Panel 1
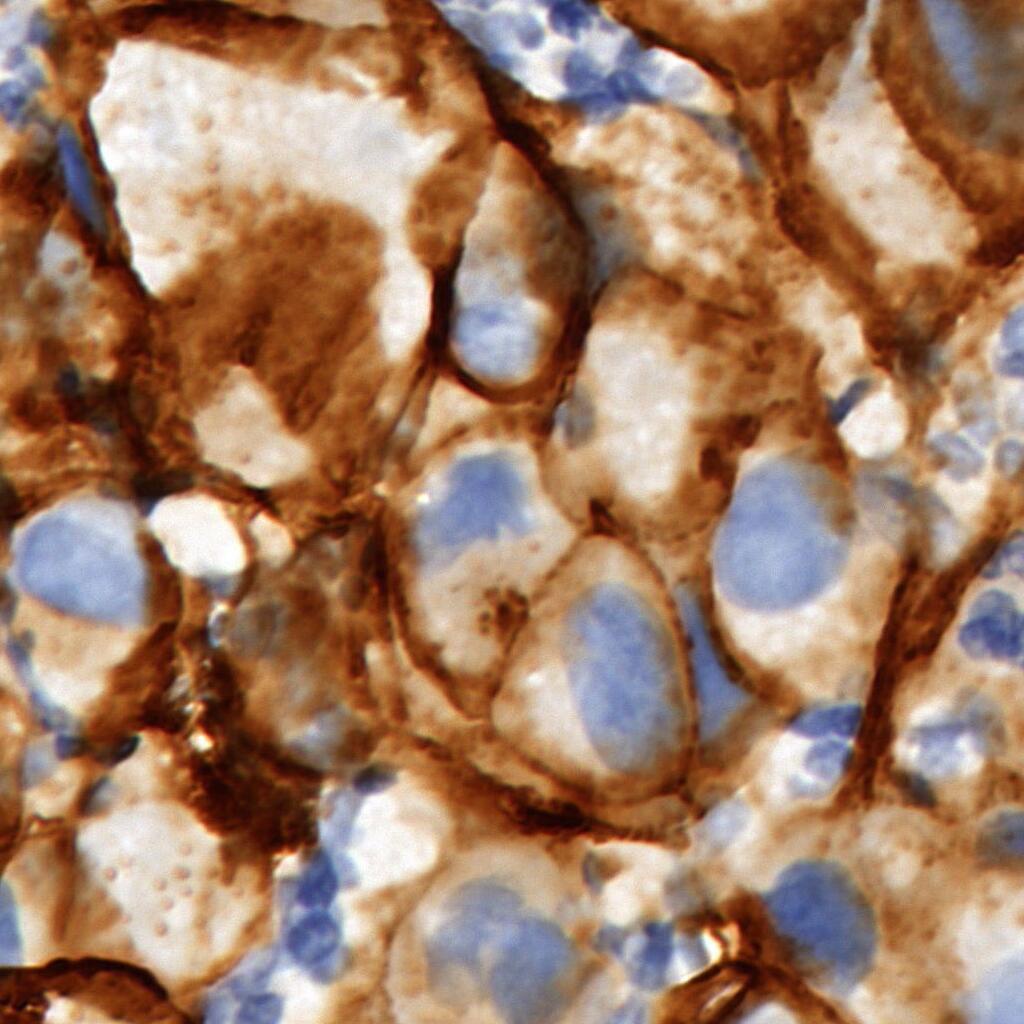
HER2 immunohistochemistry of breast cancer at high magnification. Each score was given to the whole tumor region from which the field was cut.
The region scores 3+, which is positive.
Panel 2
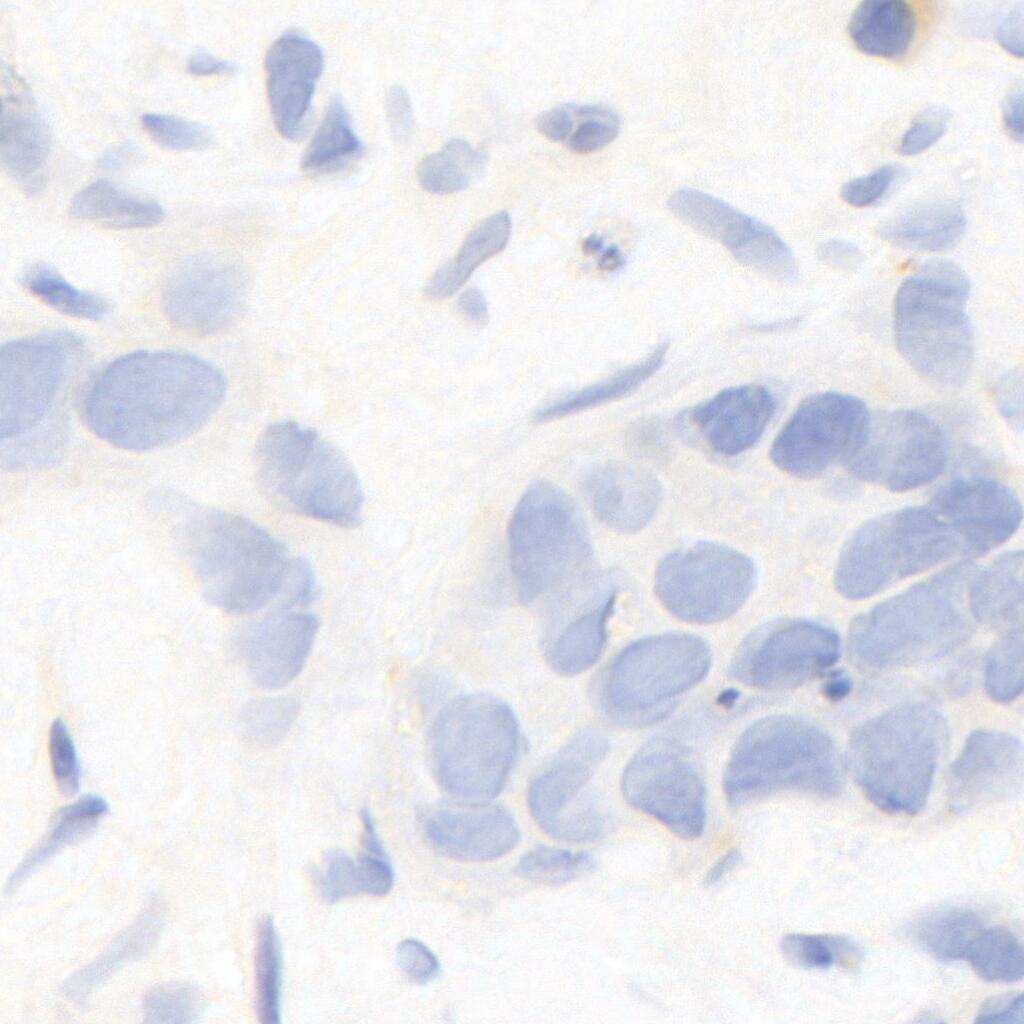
The region is negative for HER2 by immunohistochemistry (score 0).
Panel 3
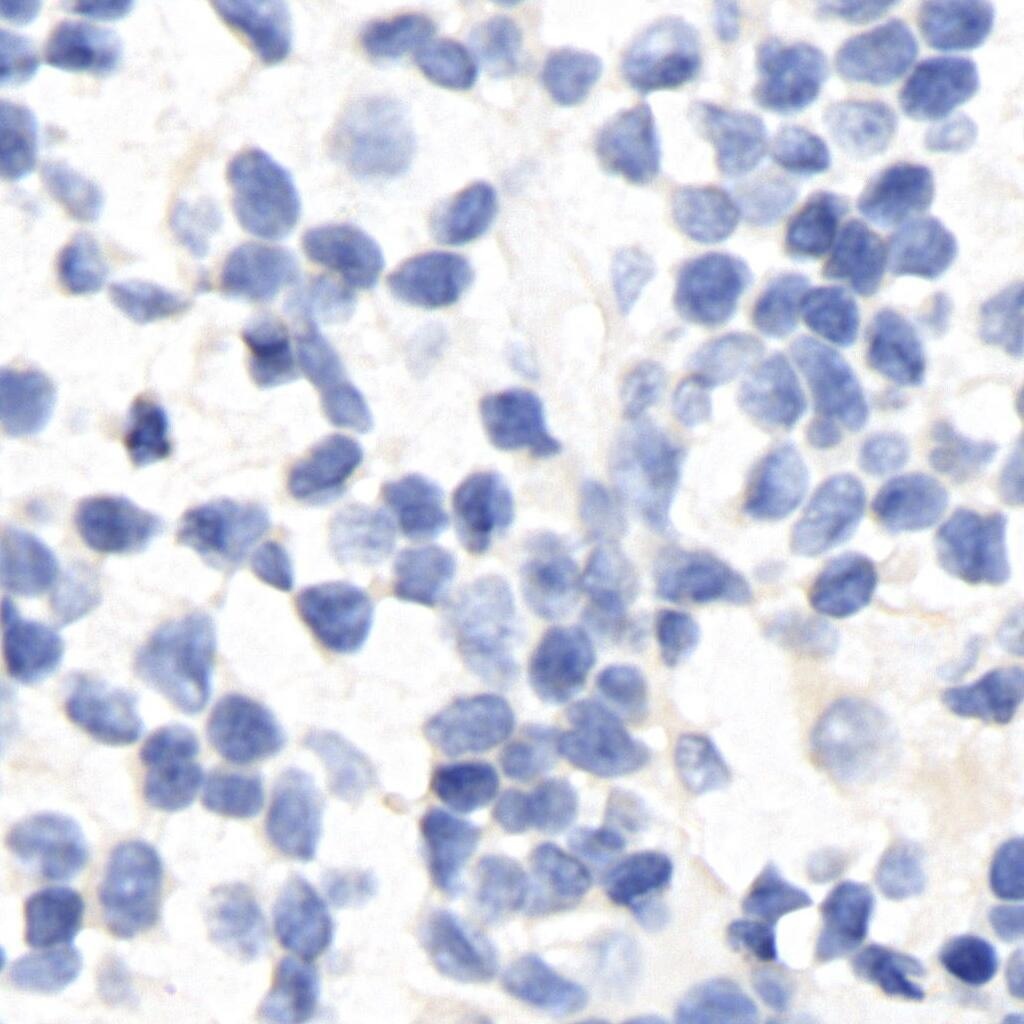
The region scores 0, which is negative.
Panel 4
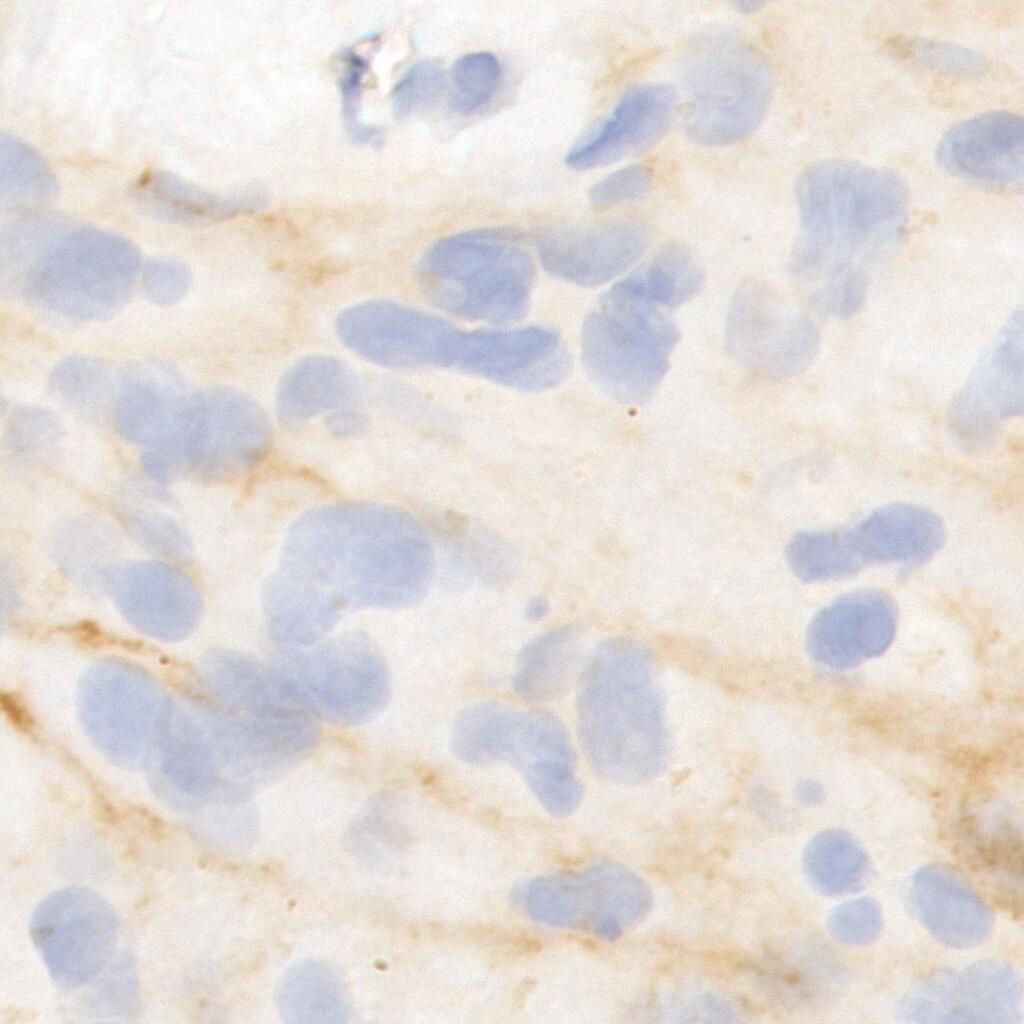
Region's HER2 IHC score: 1+, negative.